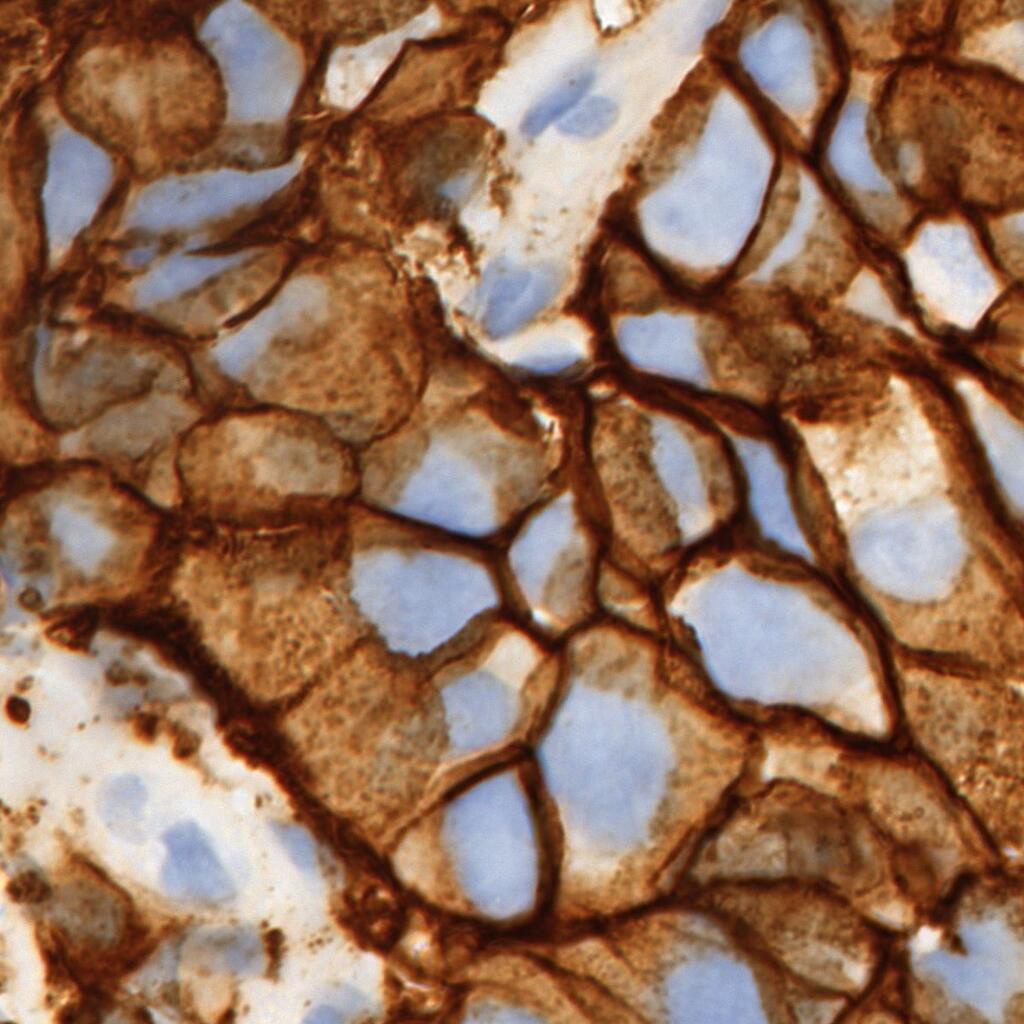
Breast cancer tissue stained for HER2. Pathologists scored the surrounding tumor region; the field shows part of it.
The region is positive for HER2 by immunohistochemistry (score 3+).